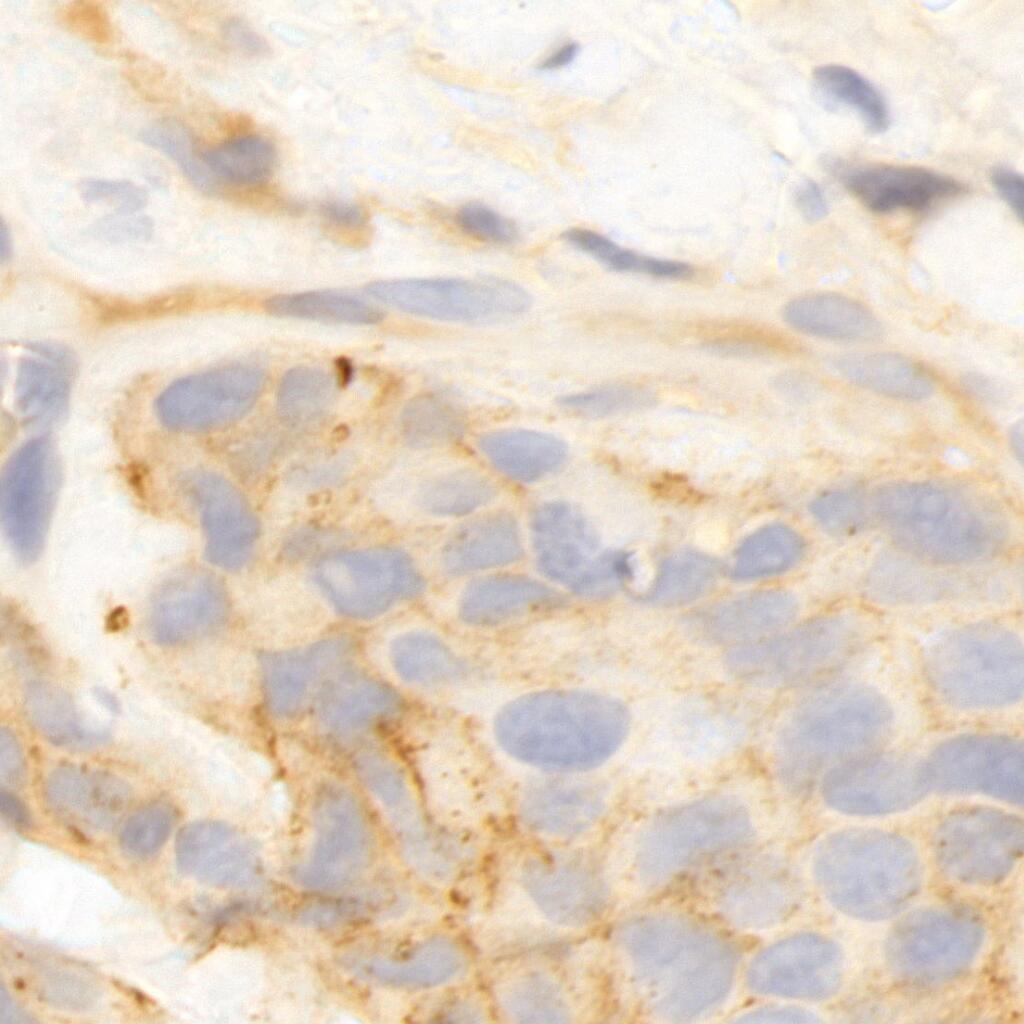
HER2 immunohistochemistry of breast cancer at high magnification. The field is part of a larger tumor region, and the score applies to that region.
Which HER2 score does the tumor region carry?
IHC score of the tumor region: 1+, negative. This score means faint or weak, incomplete membrane staining.